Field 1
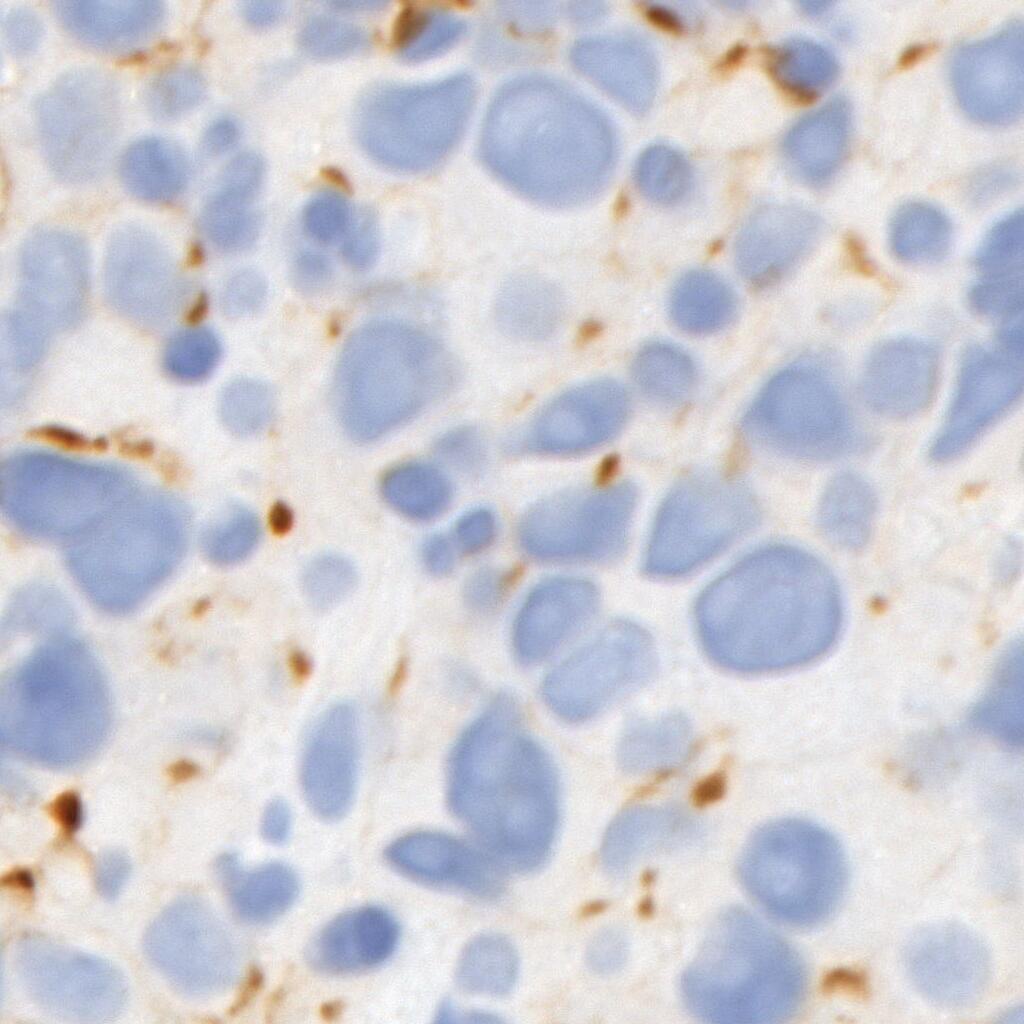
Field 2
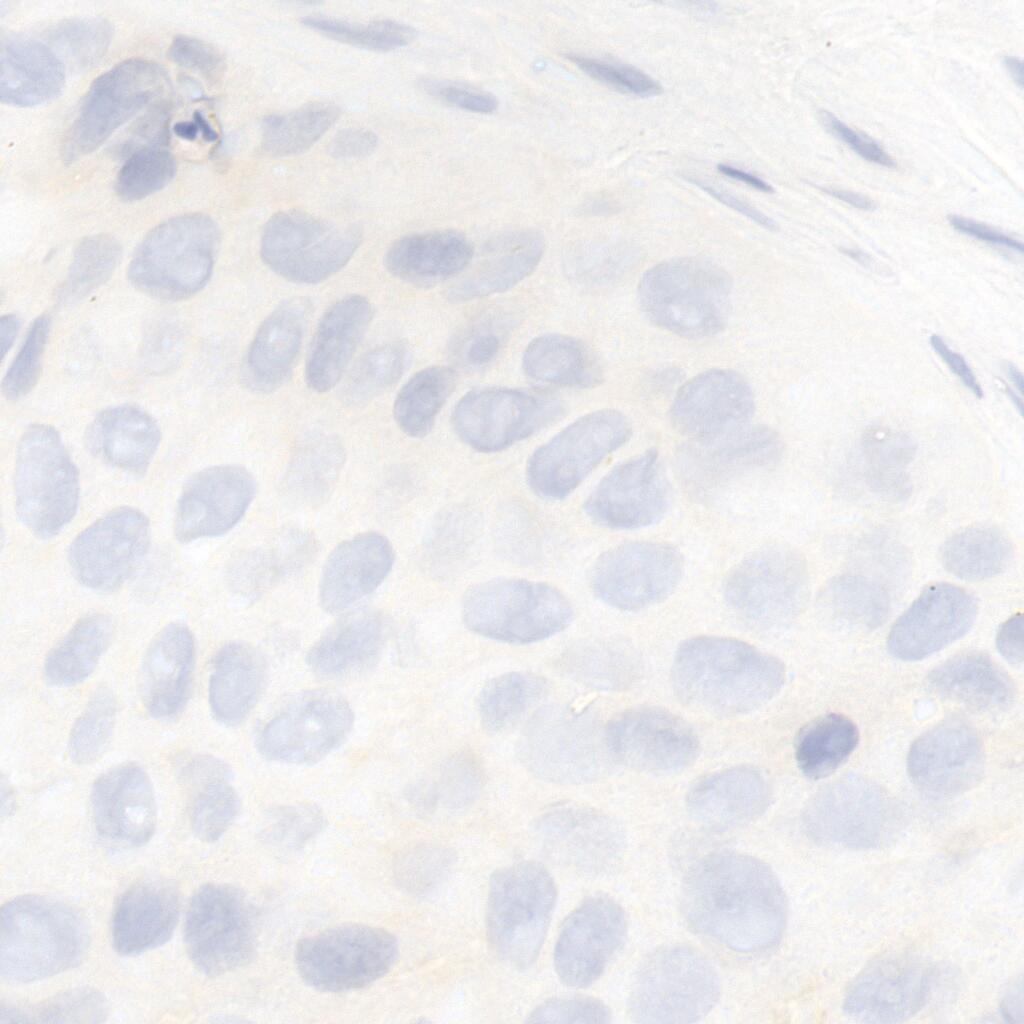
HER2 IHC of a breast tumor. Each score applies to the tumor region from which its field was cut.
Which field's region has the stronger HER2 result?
The region of Field 1 (1+) scores higher than the region of Field 2 (0).
Field 1: negative.
Field 2: negative.